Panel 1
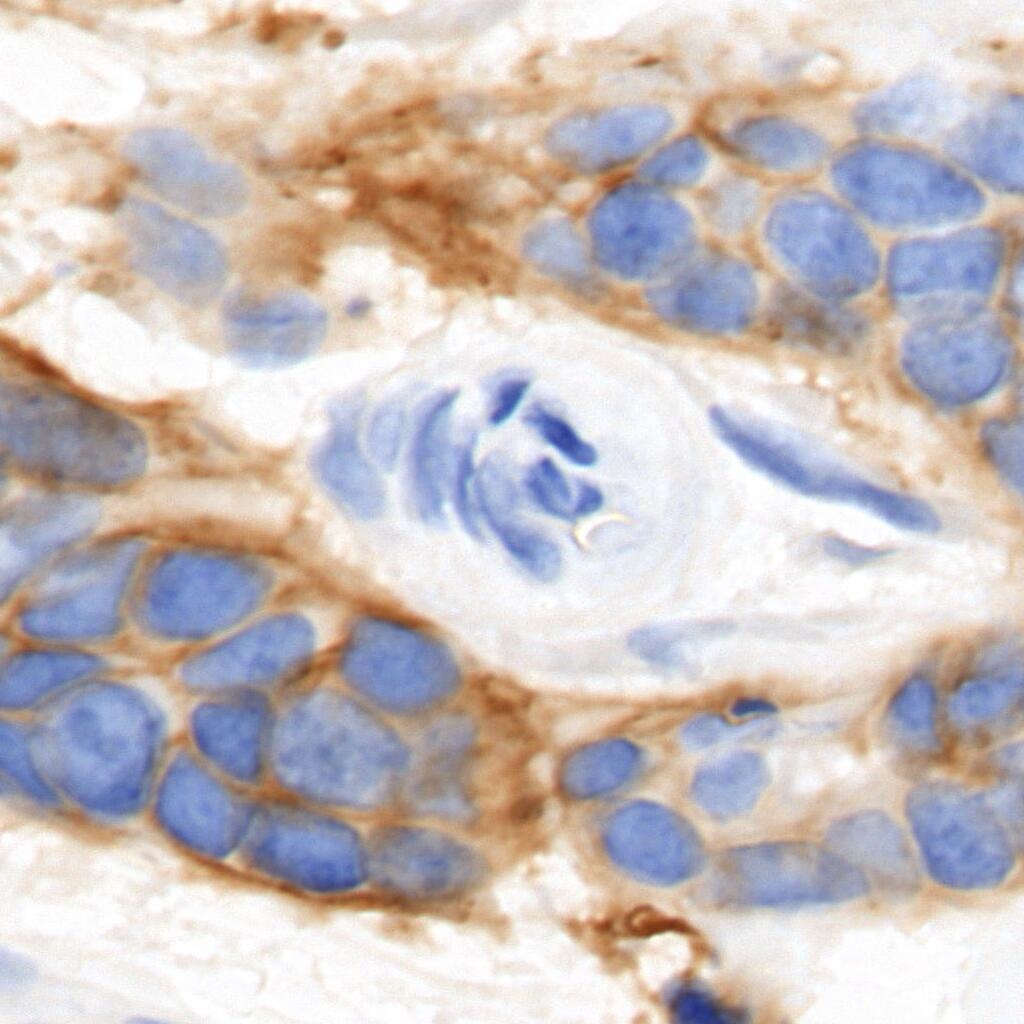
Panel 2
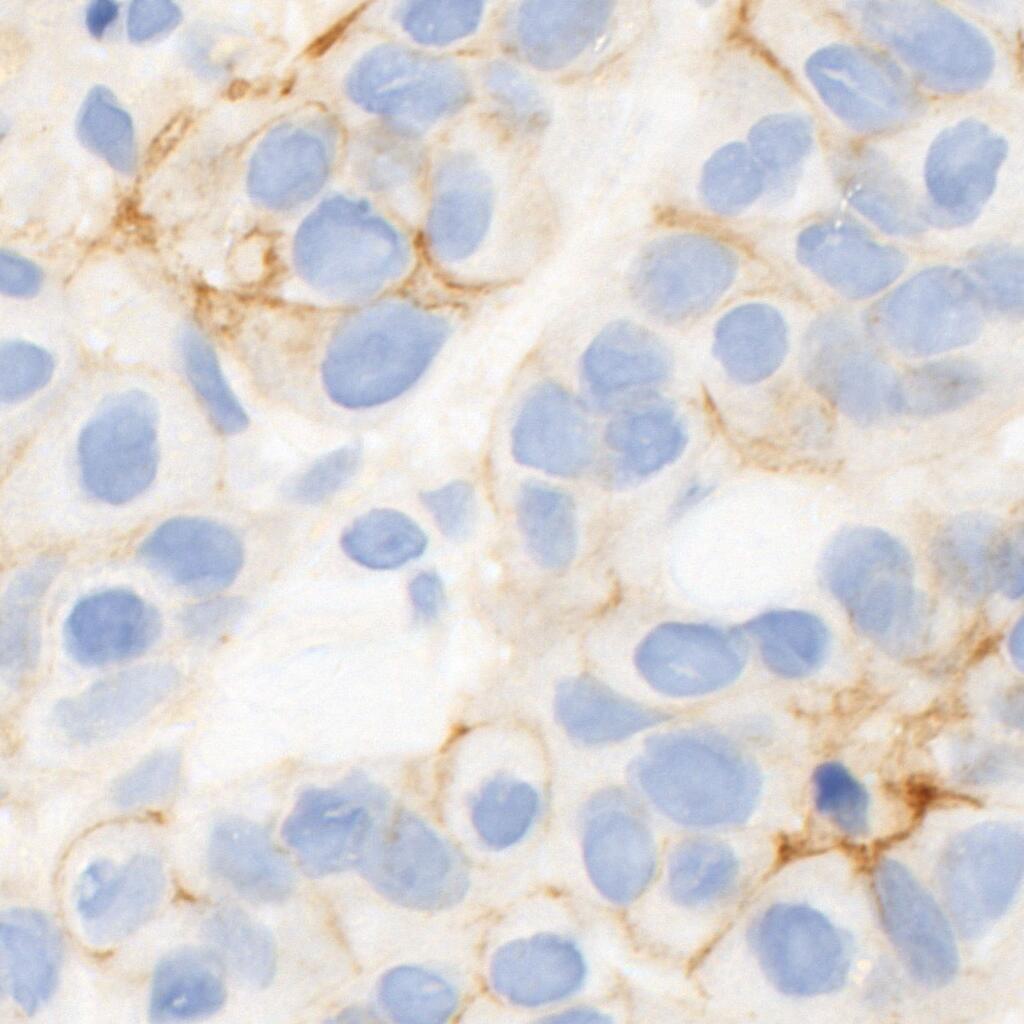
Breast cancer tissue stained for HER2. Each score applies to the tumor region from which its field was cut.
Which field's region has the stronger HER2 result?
The region of Panel 1 (2+) scores higher than the region of Panel 2 (1+).
Panel 1: equivocal.
Panel 2: negative.